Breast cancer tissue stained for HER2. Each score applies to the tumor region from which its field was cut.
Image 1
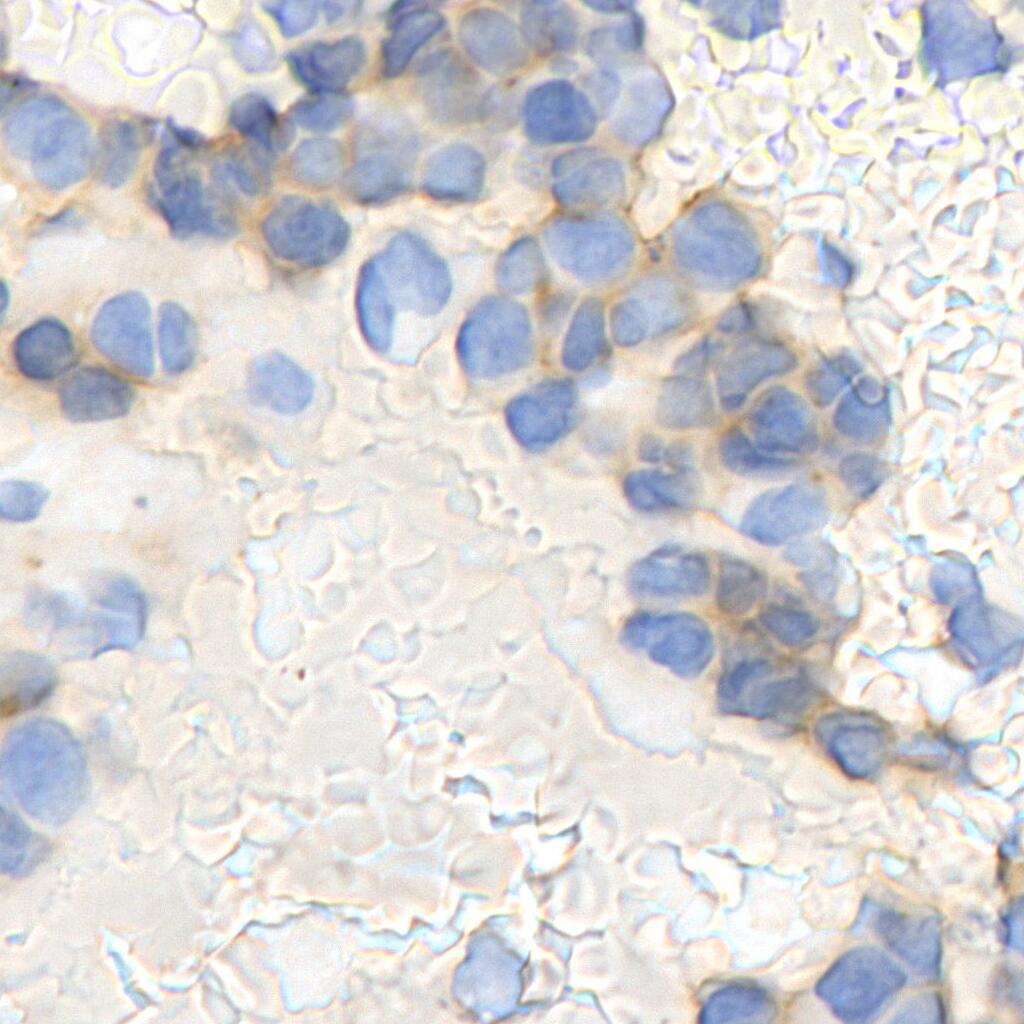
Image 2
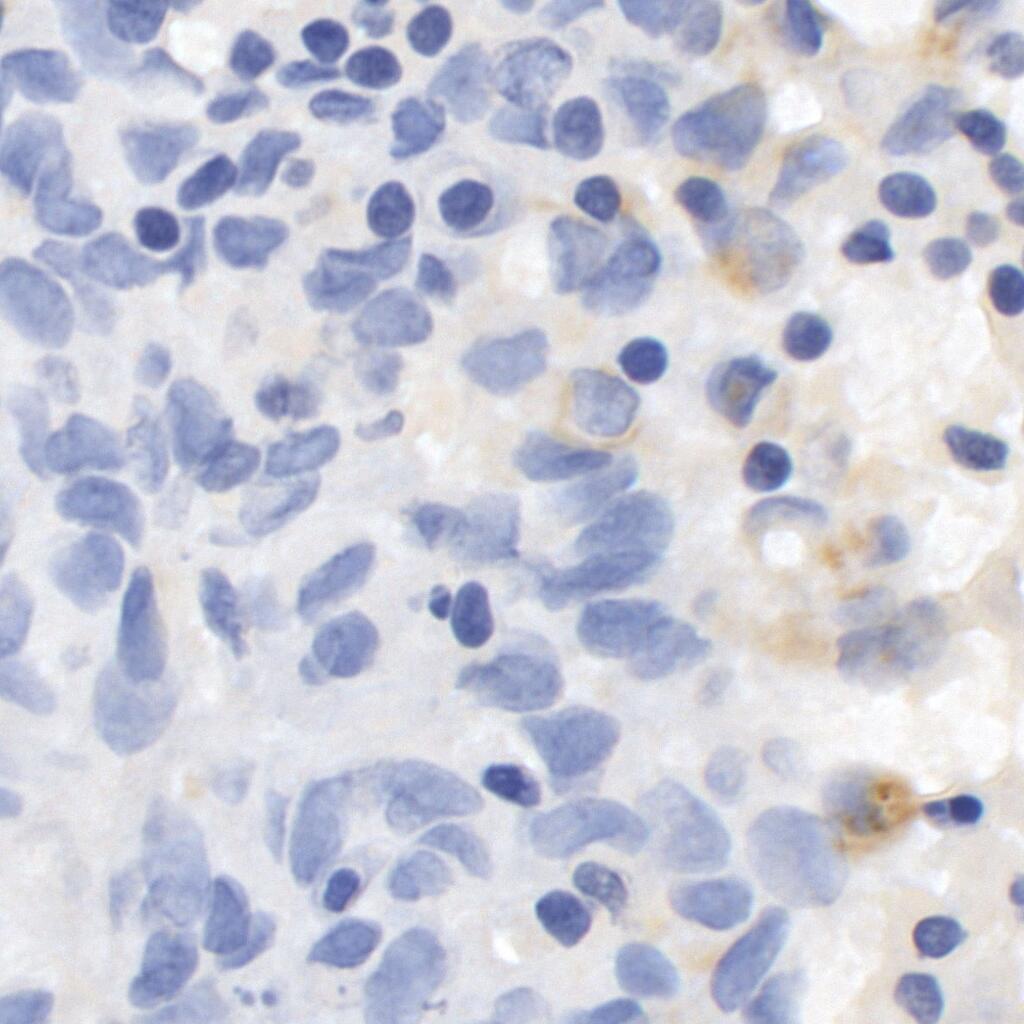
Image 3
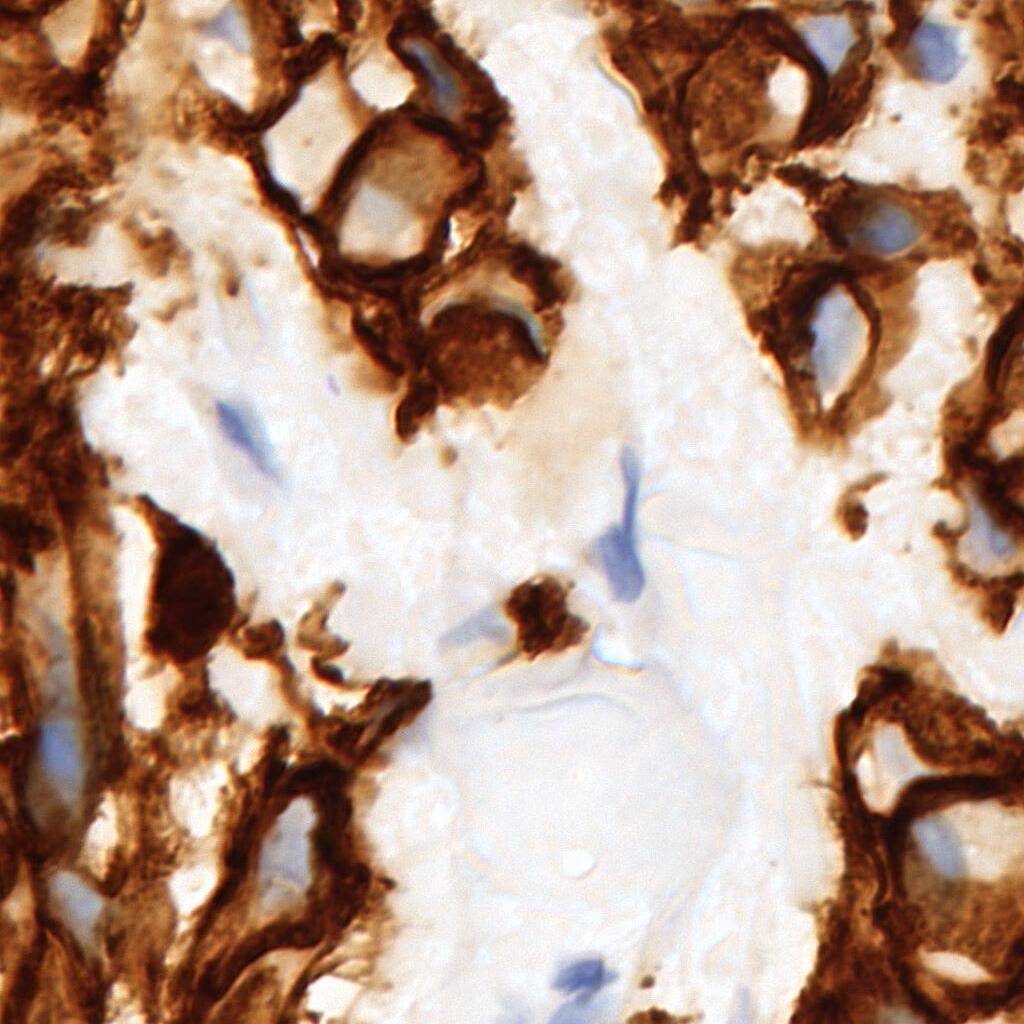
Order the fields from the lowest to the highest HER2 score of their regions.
Image 2 (0), Image 1 (1+), Image 3 (3+).
Image 1: negative.
Image 2: negative.
Image 3: positive.